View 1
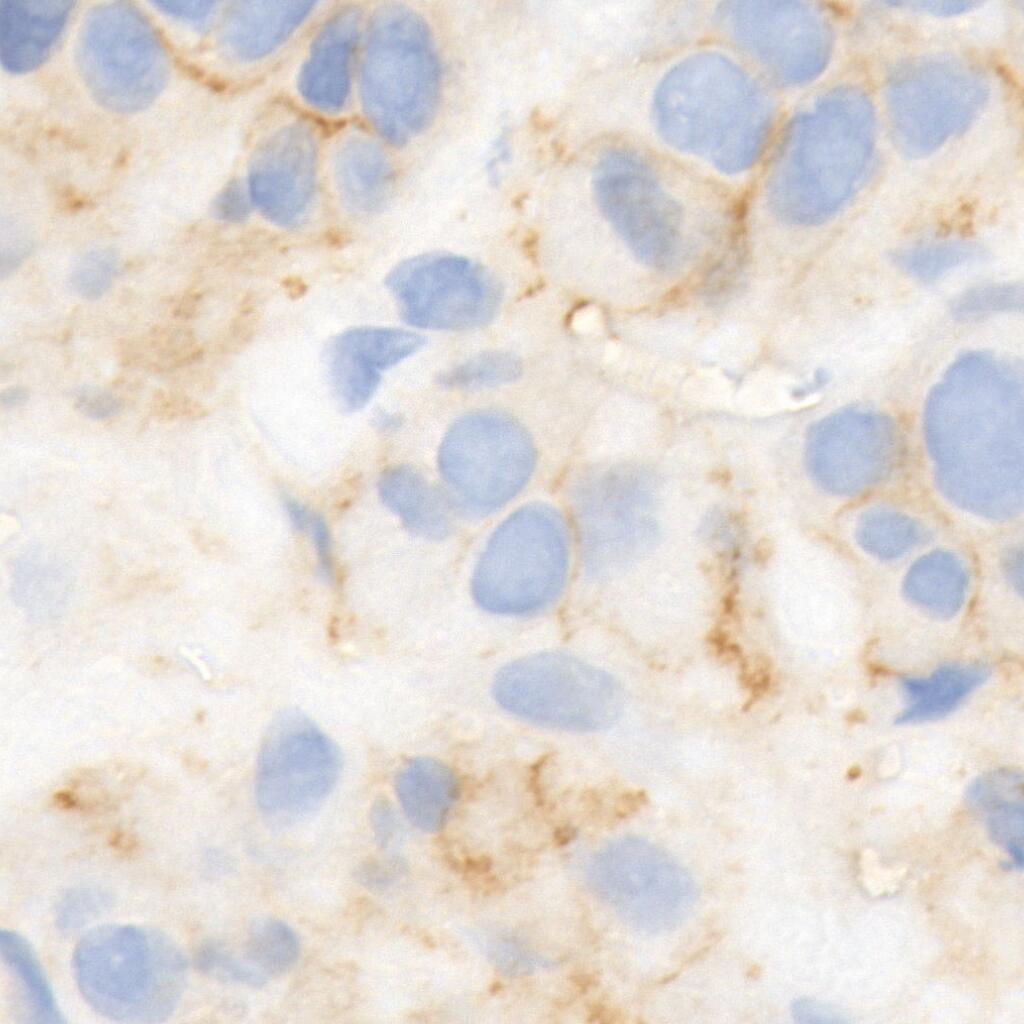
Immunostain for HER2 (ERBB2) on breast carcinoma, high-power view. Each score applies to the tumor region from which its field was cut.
{"region_her2_ihc_score": "1+", "interpretation": "negative"}
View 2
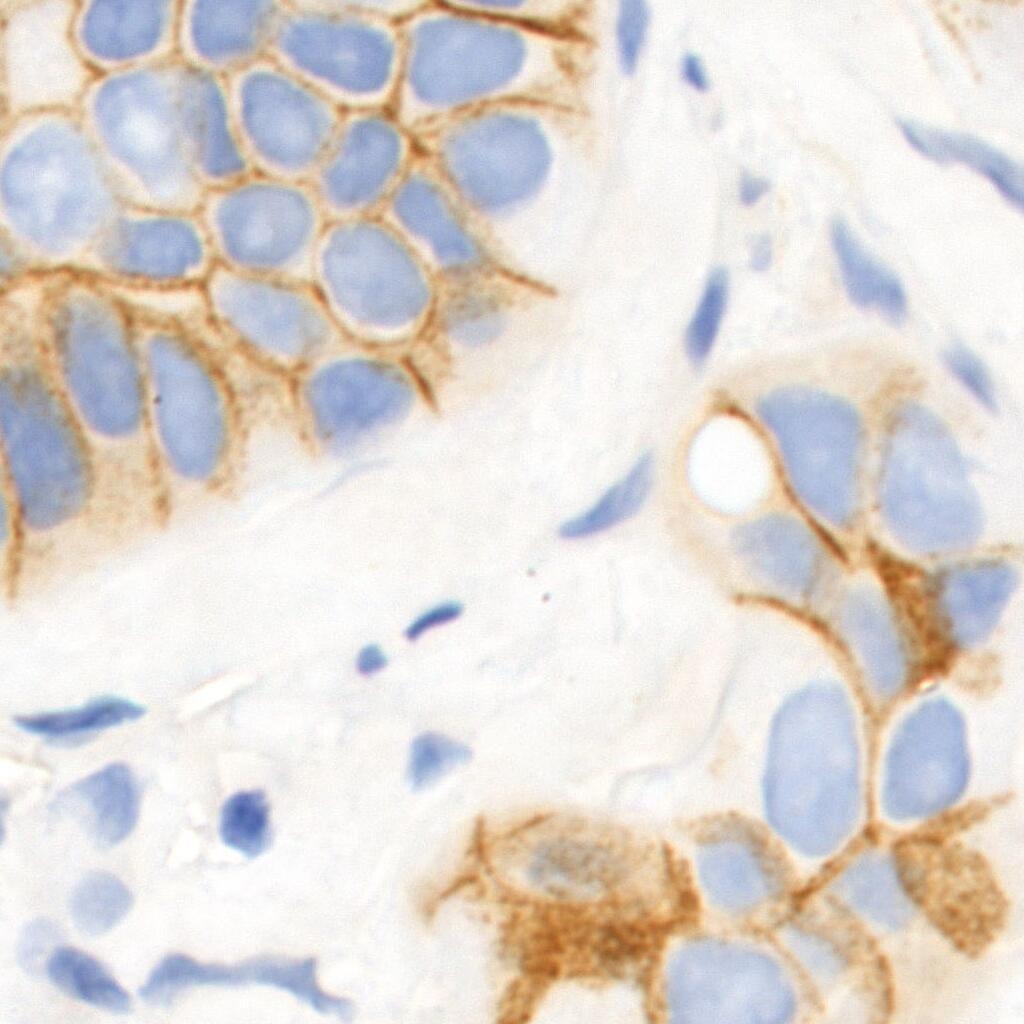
{"region_her2_ihc_score": "2+", "interpretation": "equivocal"}
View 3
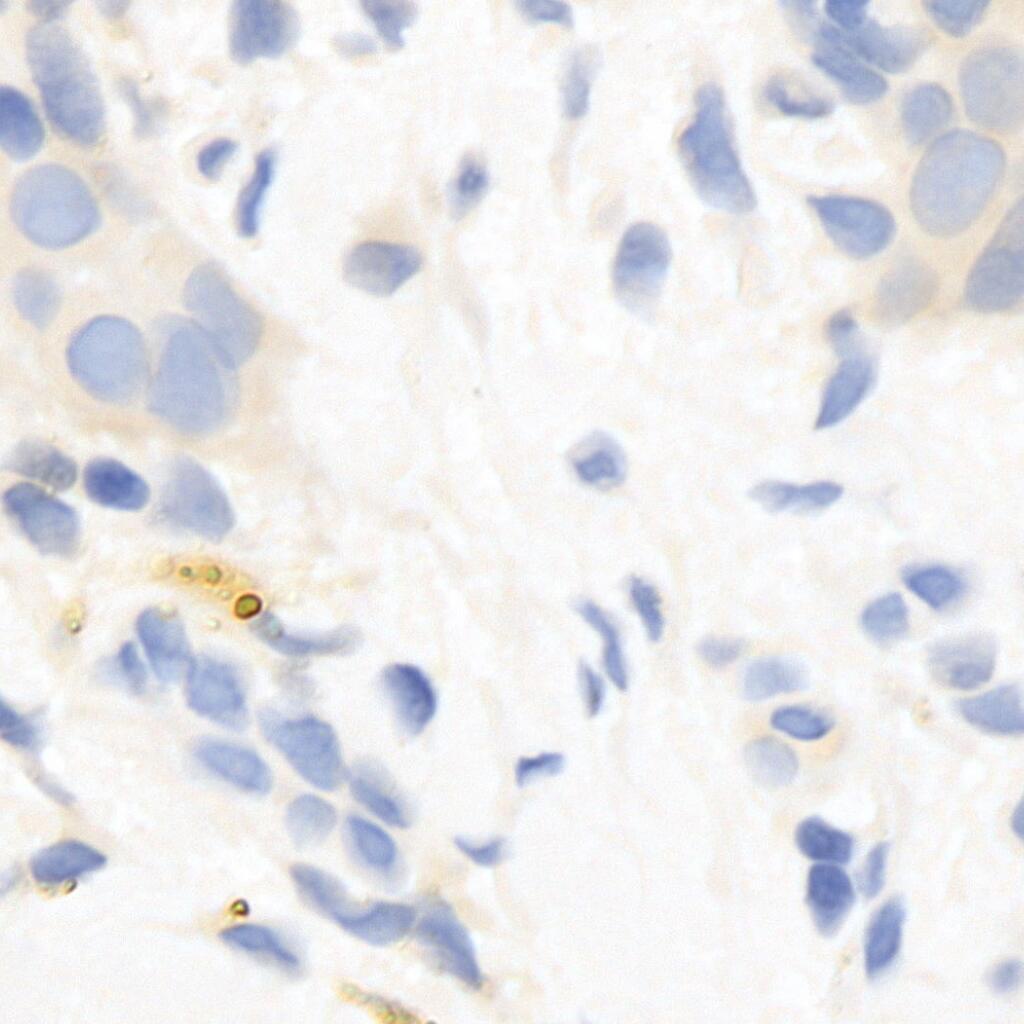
{"region_her2_ihc_score": "0", "interpretation": "negative"}
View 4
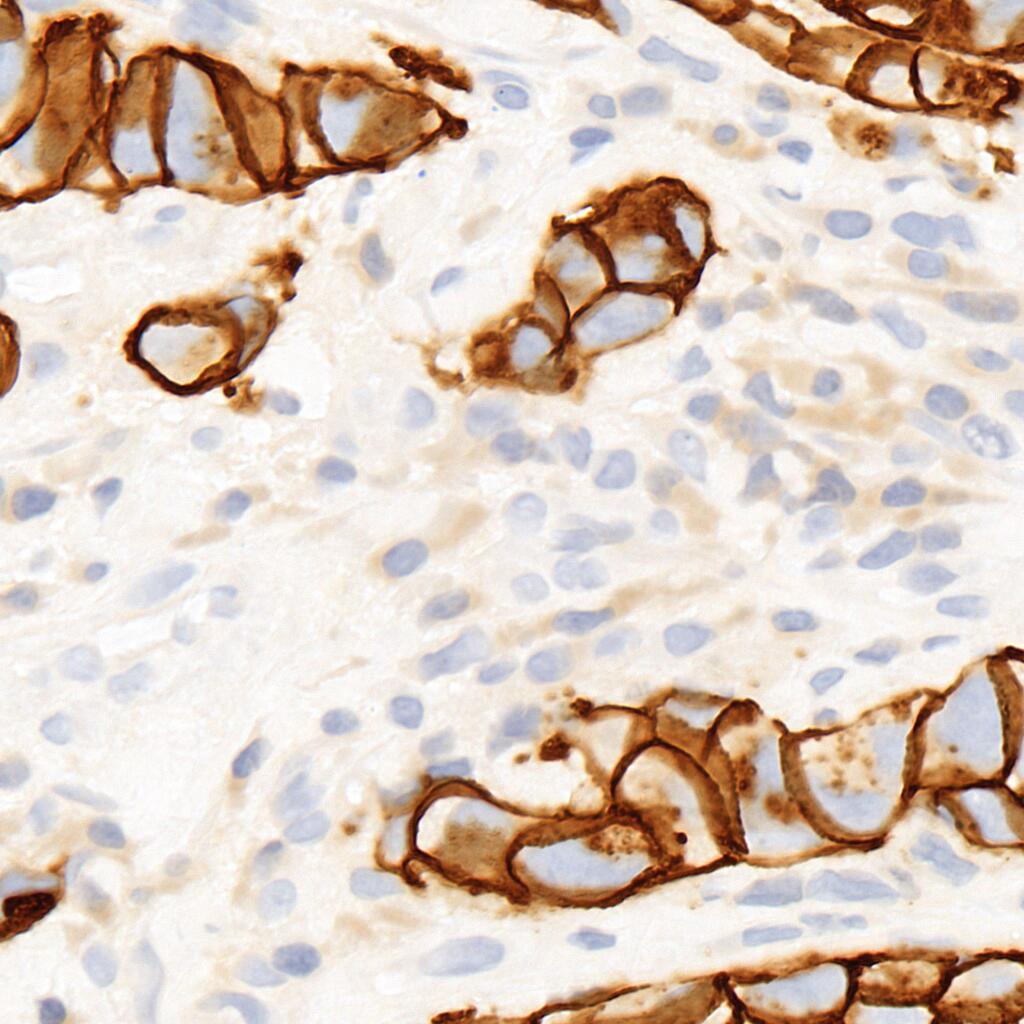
{"region_her2_ihc_score": "3+", "interpretation": "positive"}